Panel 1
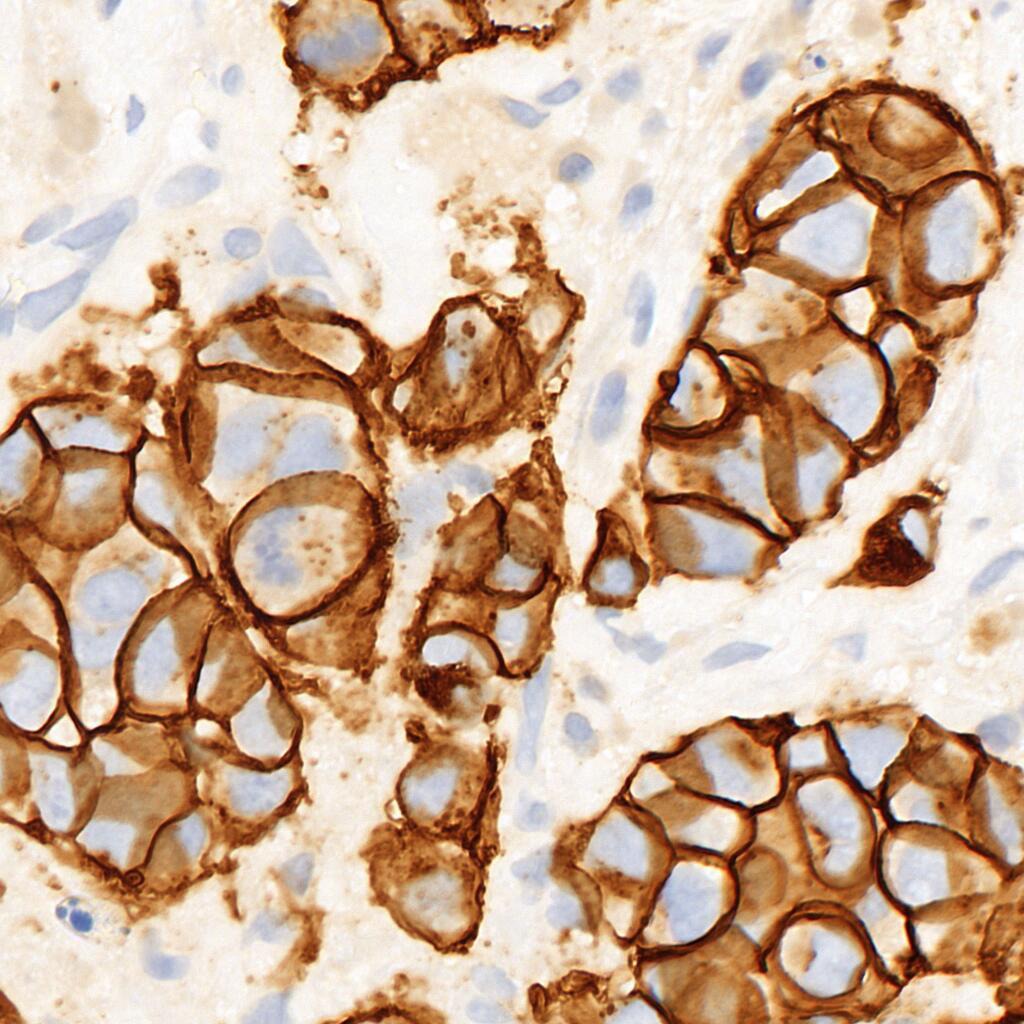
HER2 immunohistochemistry of breast cancer at high magnification.
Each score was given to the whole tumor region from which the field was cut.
Region's HER2 IHC score: 3+
Interpretation: positive
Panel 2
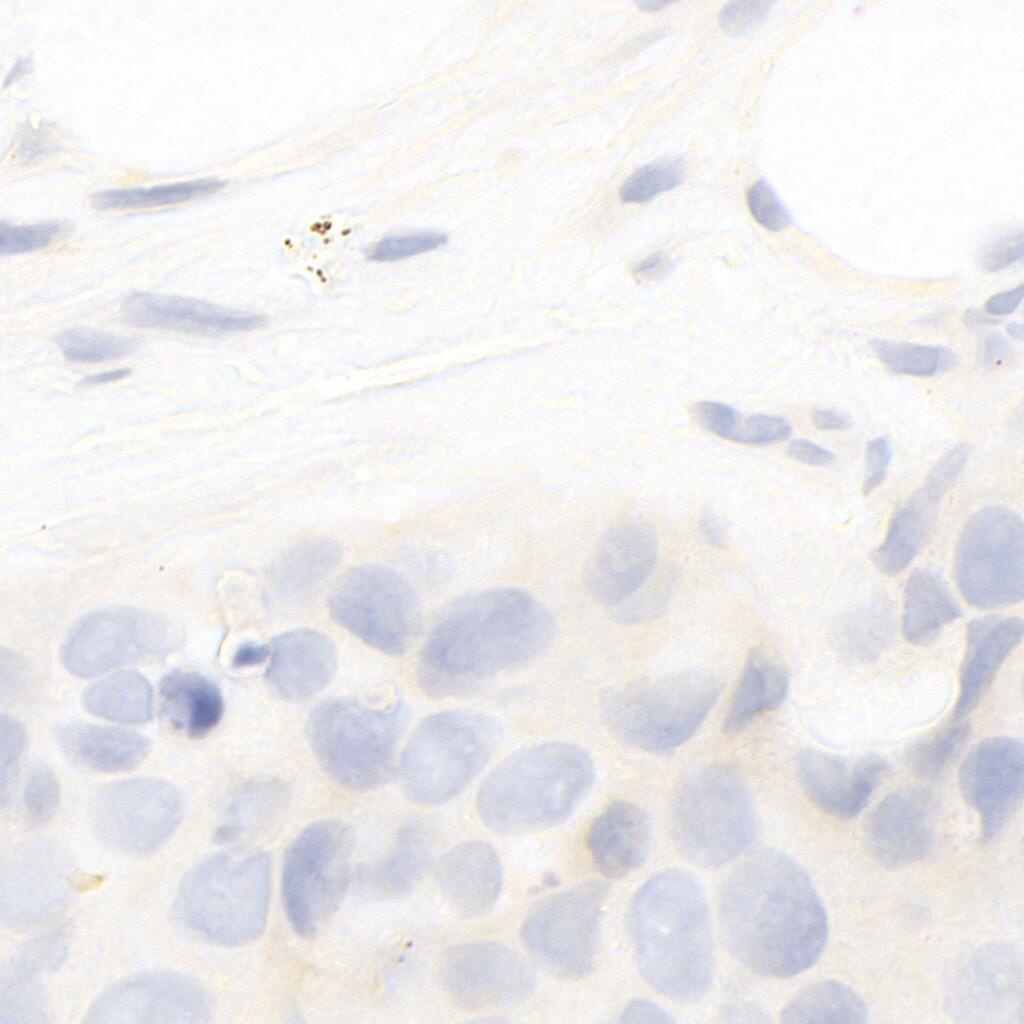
Region's HER2 IHC score: 0
Interpretation: negative
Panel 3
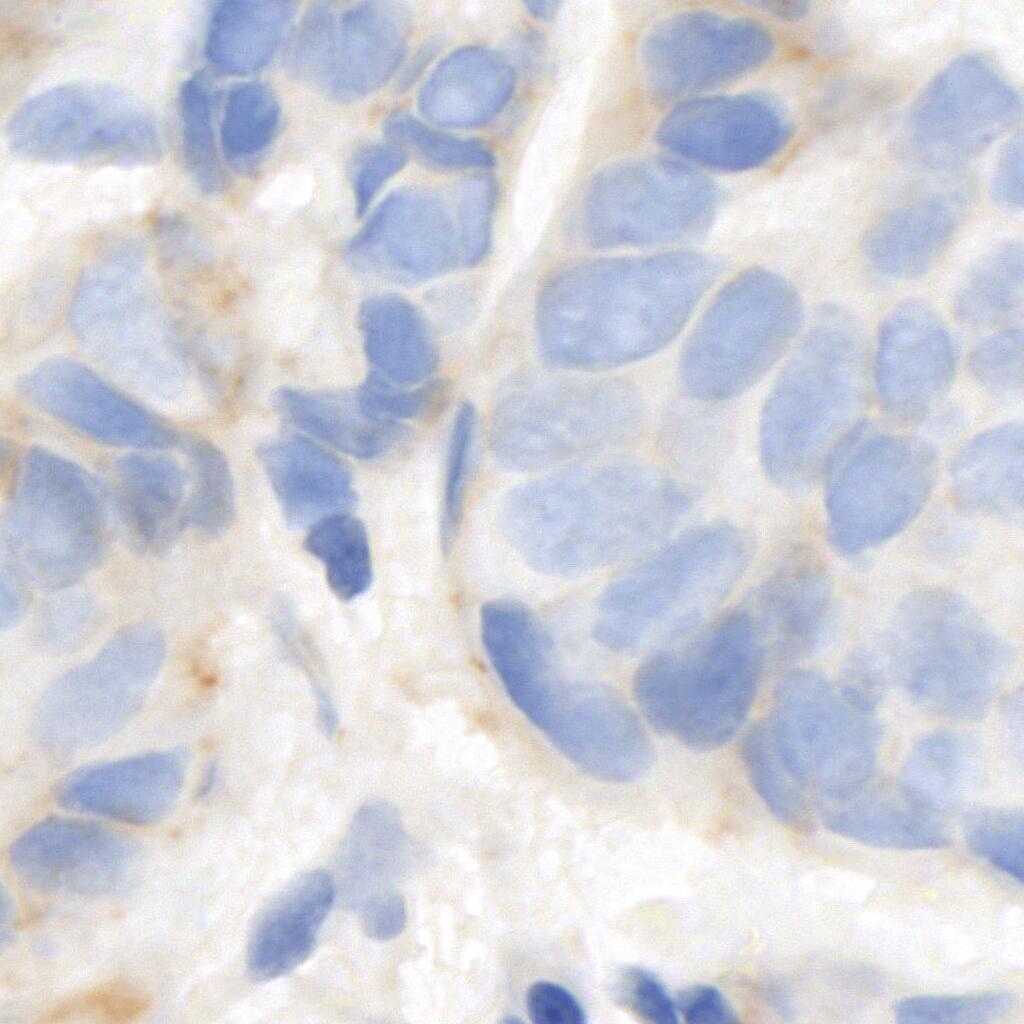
HER2 score of the region: 1+
Interpretation: negative